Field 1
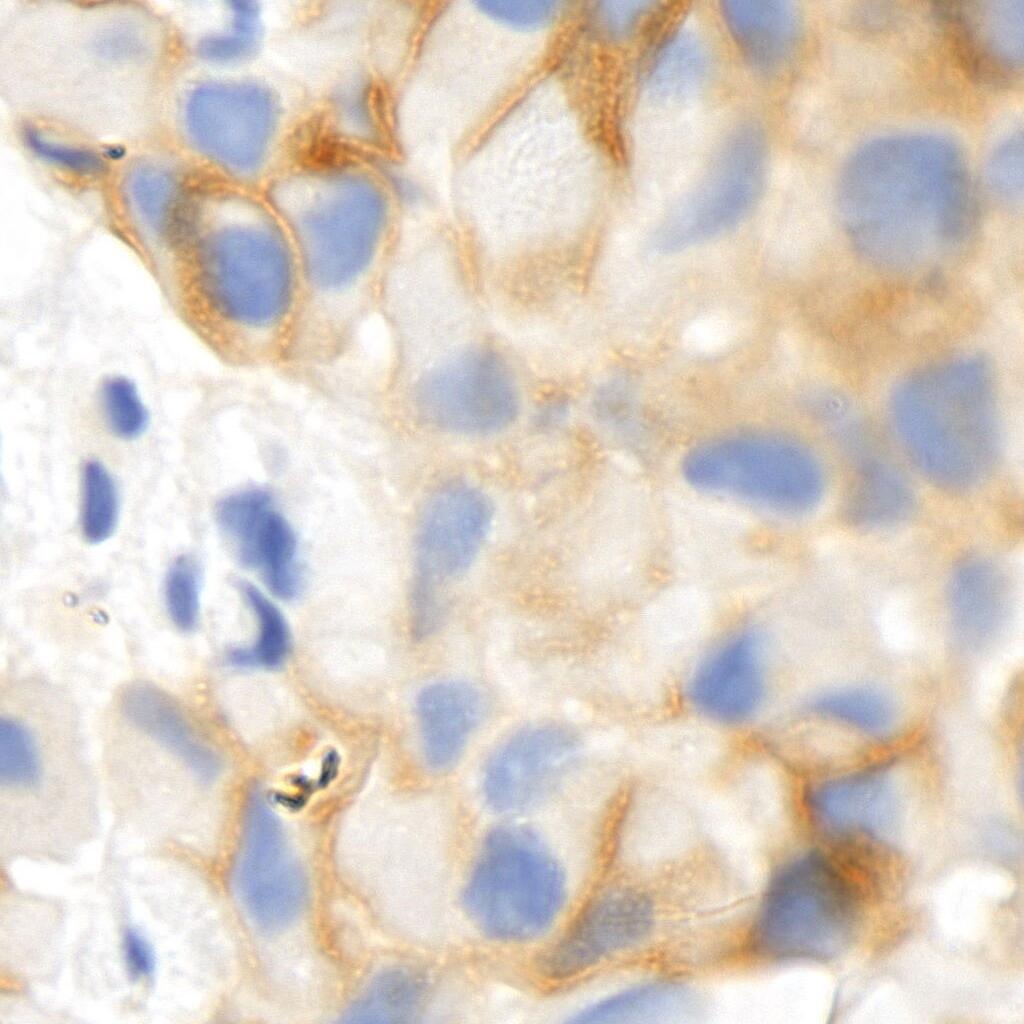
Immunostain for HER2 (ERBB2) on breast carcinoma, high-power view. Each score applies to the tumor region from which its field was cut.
IHC score of the tumor region: 2+, equivocal.
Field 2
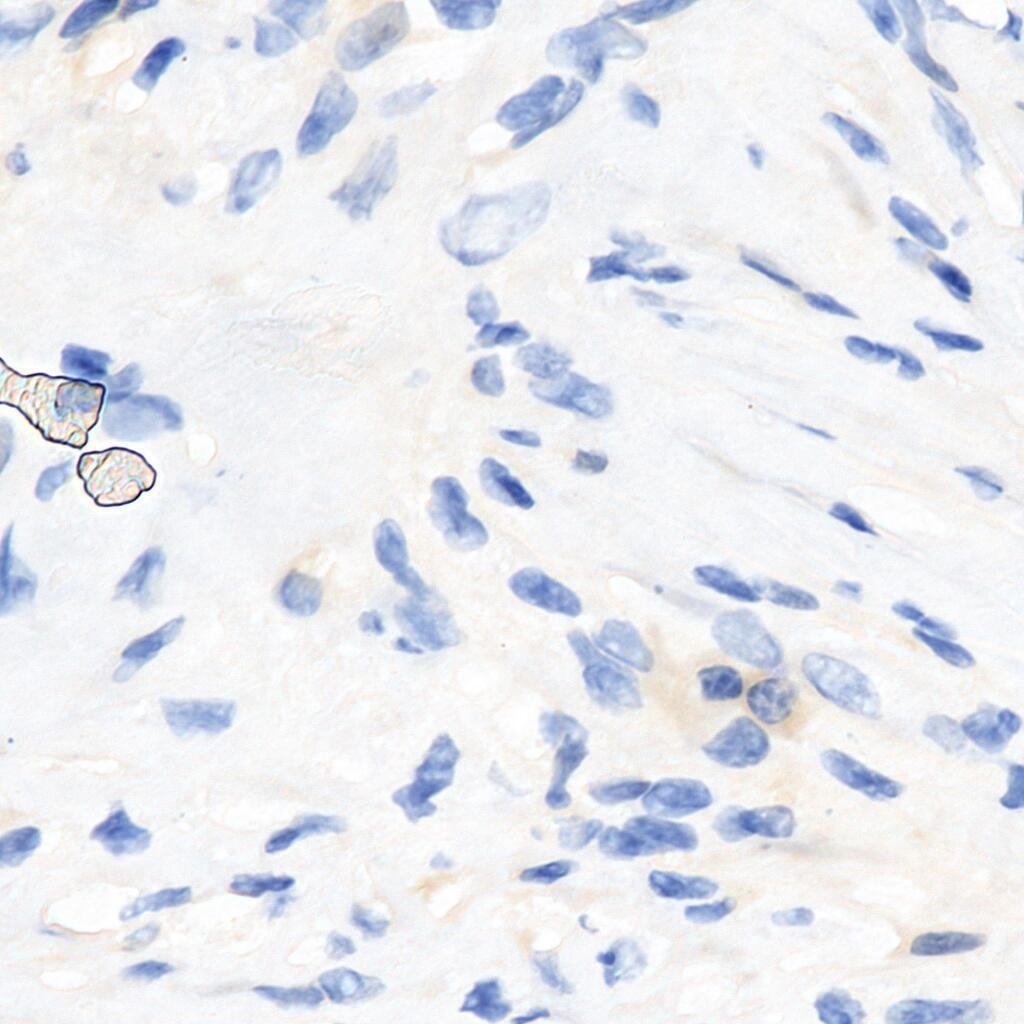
HER2 score of the region: 0 (negative).
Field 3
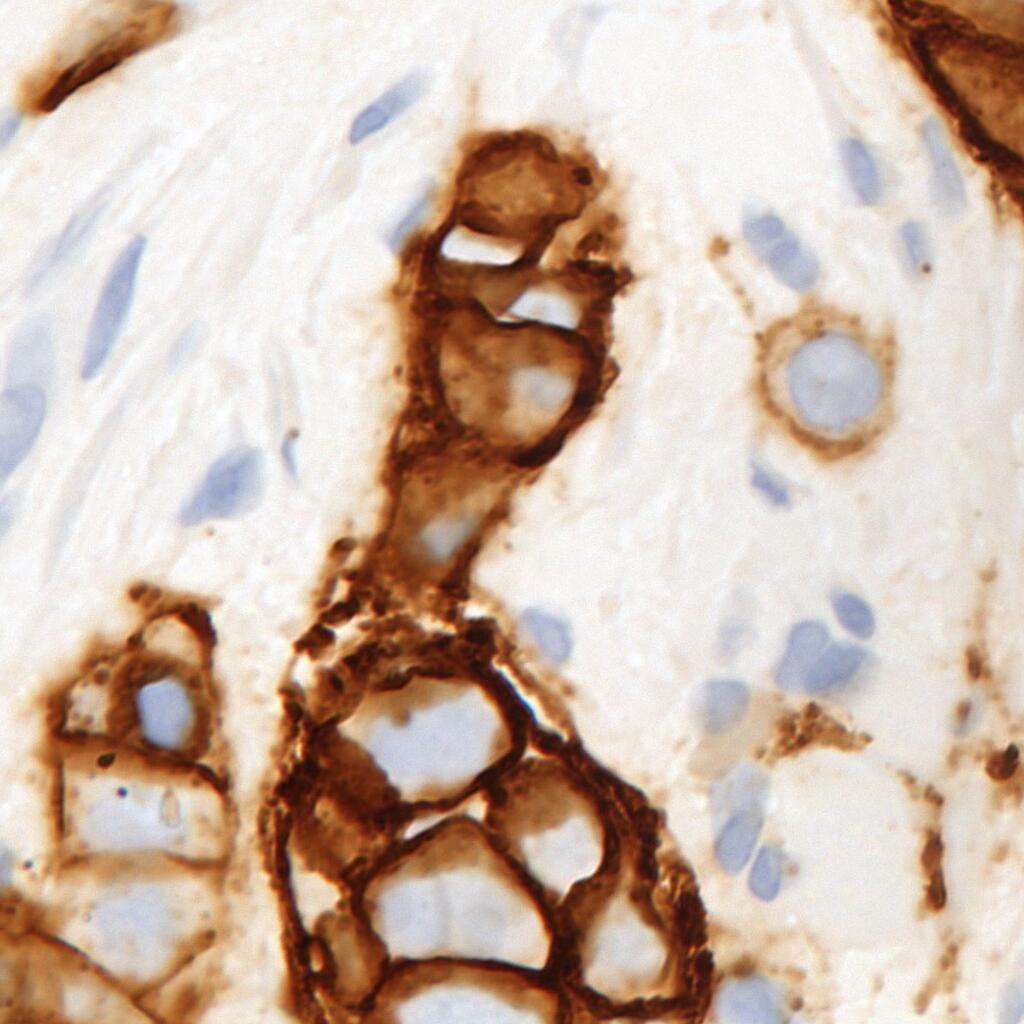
HER2 score of the region: 3+ (positive).